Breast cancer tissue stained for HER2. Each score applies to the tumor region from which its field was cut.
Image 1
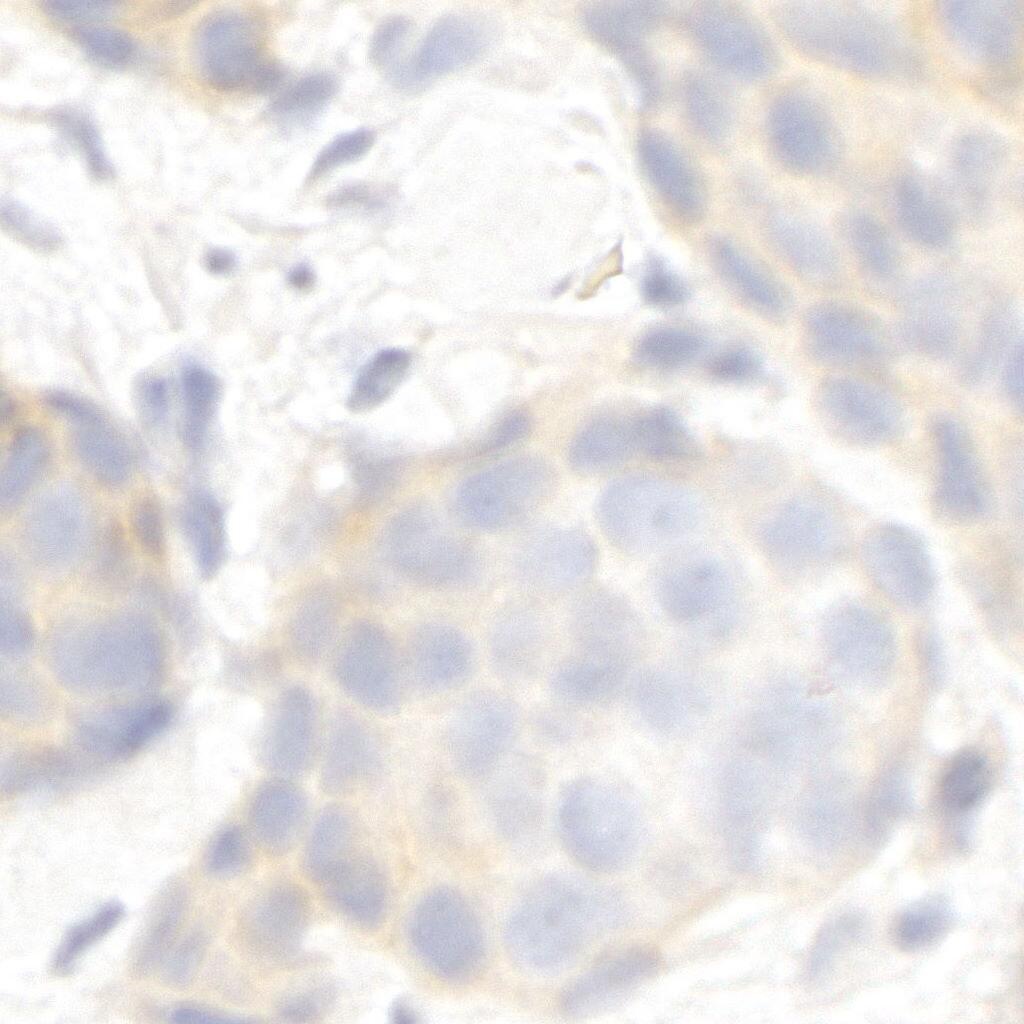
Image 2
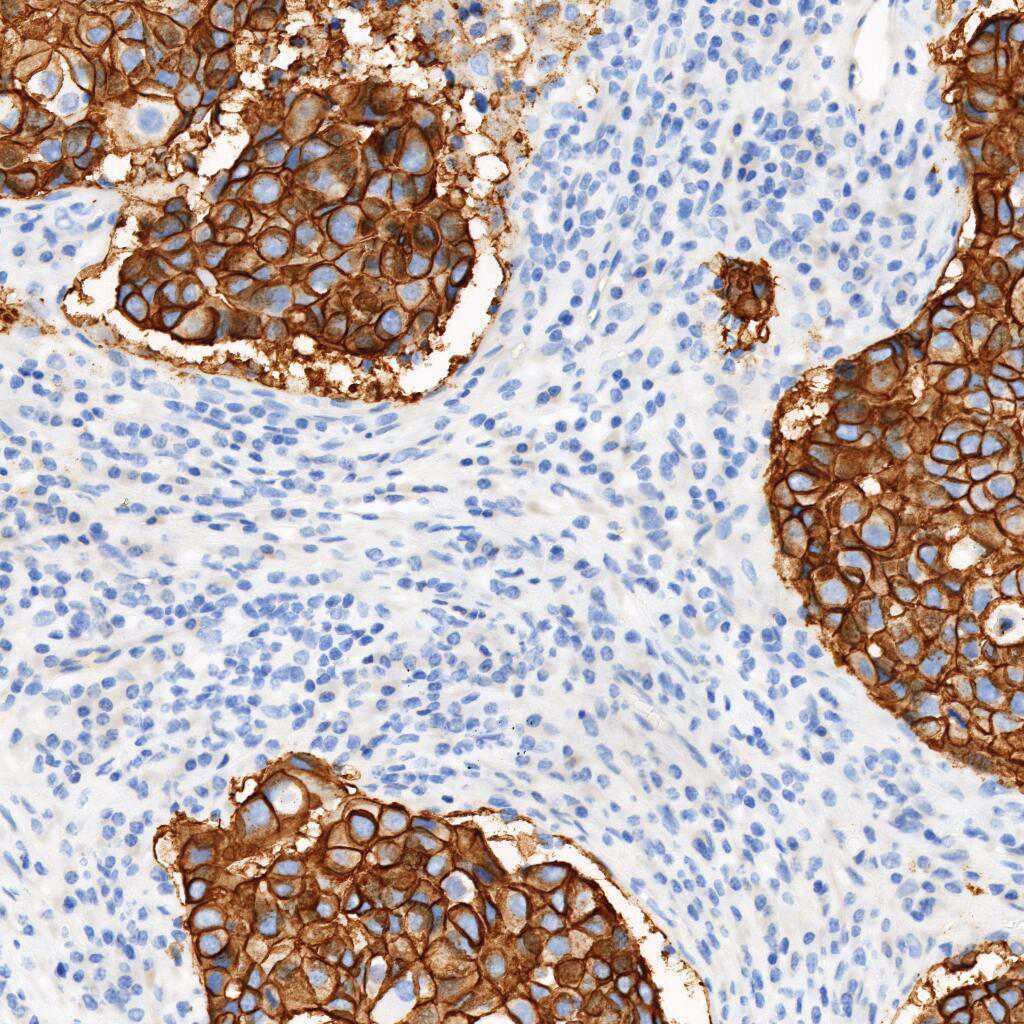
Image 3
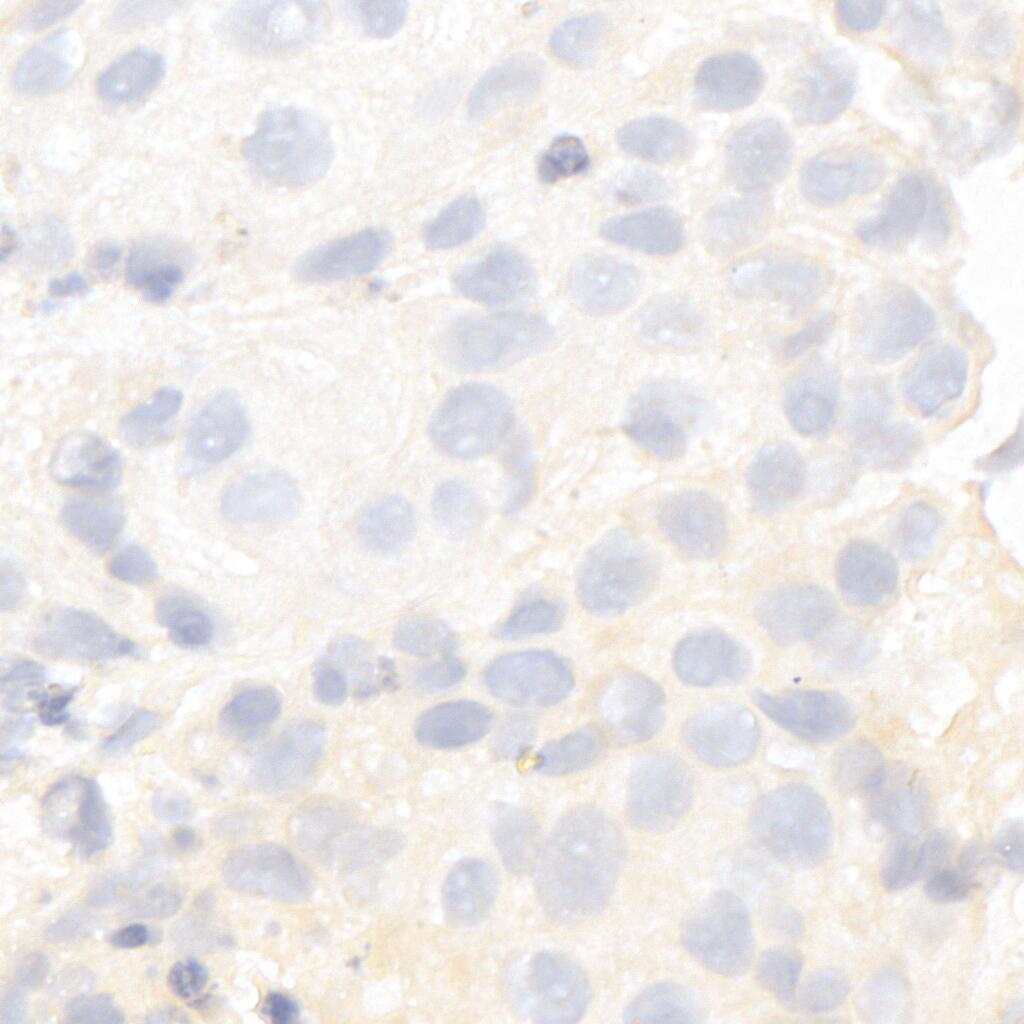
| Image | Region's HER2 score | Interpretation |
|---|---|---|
| 1 | 0 | negative |
| 2 | 3+ | positive |
| 3 | 0 | negative |